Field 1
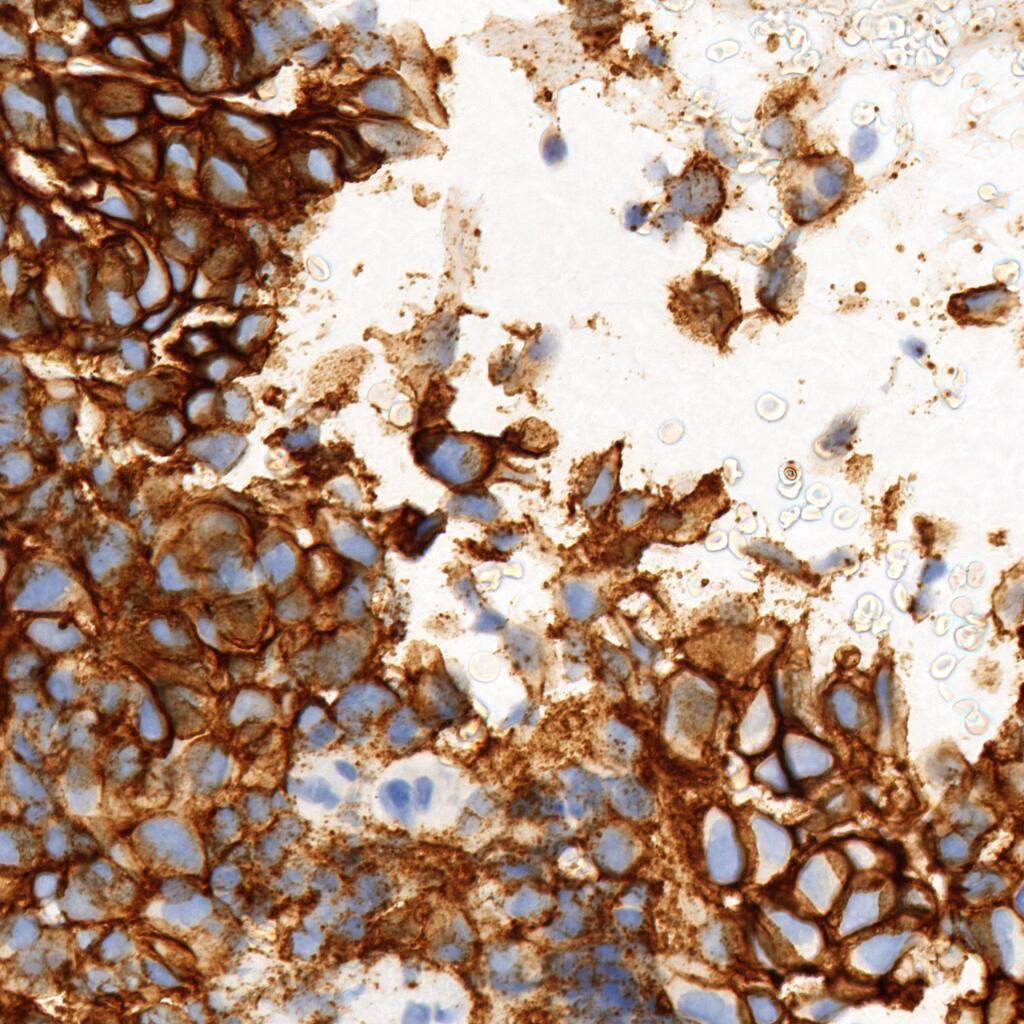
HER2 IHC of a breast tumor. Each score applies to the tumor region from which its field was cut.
HER2 score of the region: 3+
Interpretation: positive
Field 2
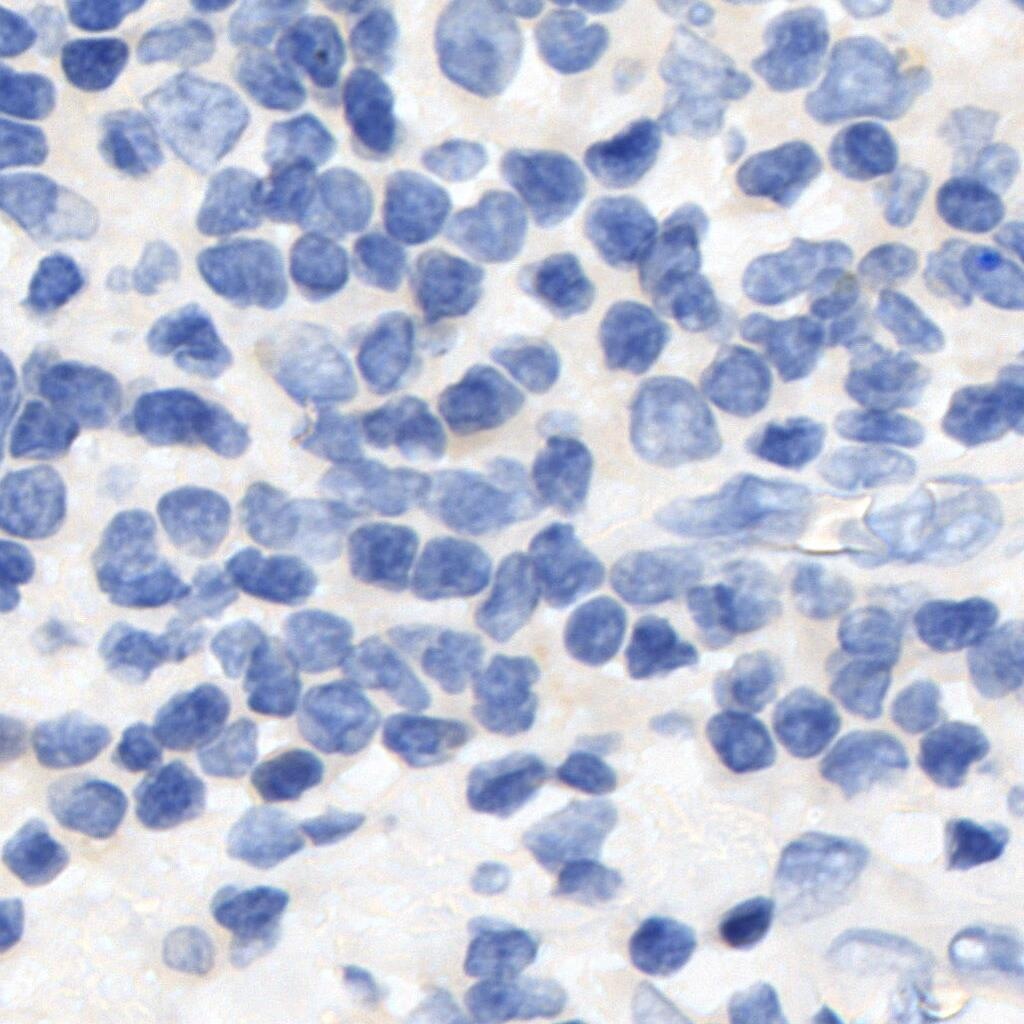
HER2 score of the region: 0
Interpretation: negative
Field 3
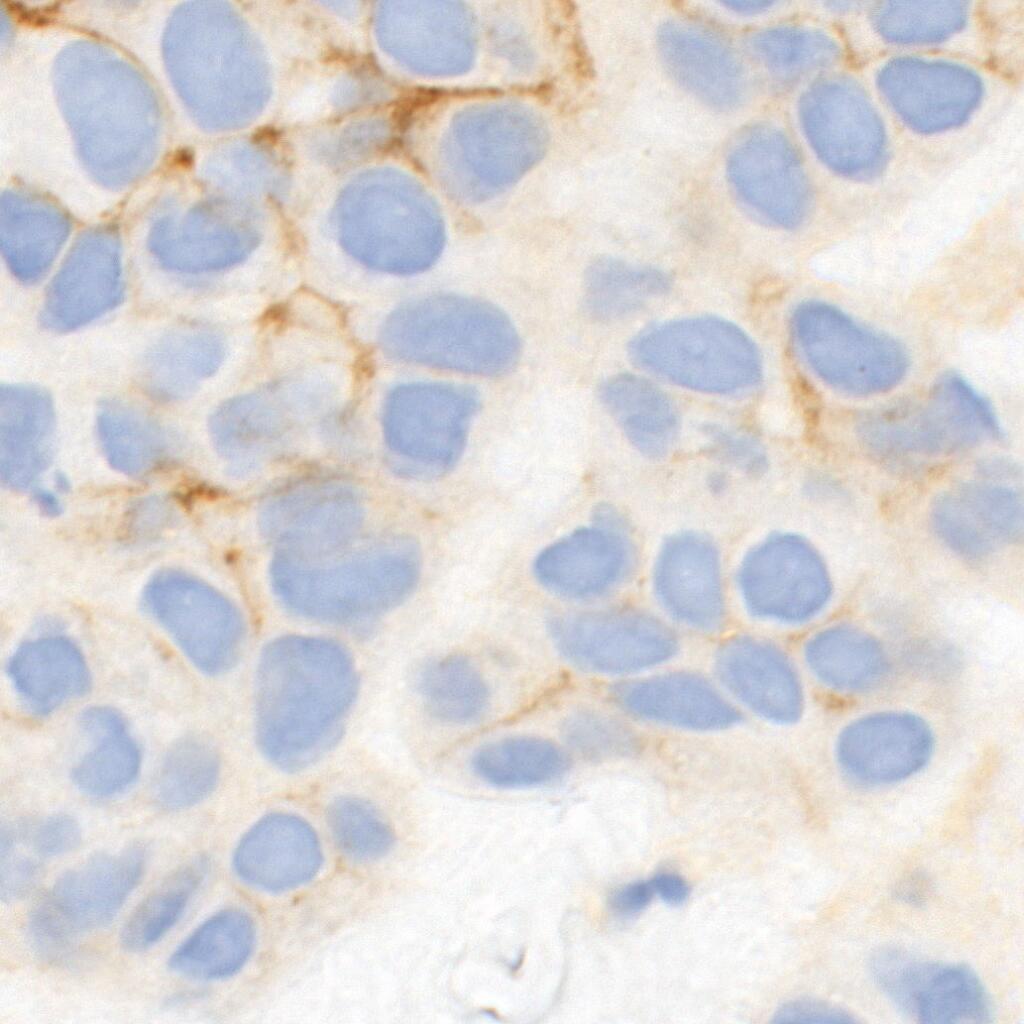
Region's HER2 IHC score: 1+
Interpretation: negative
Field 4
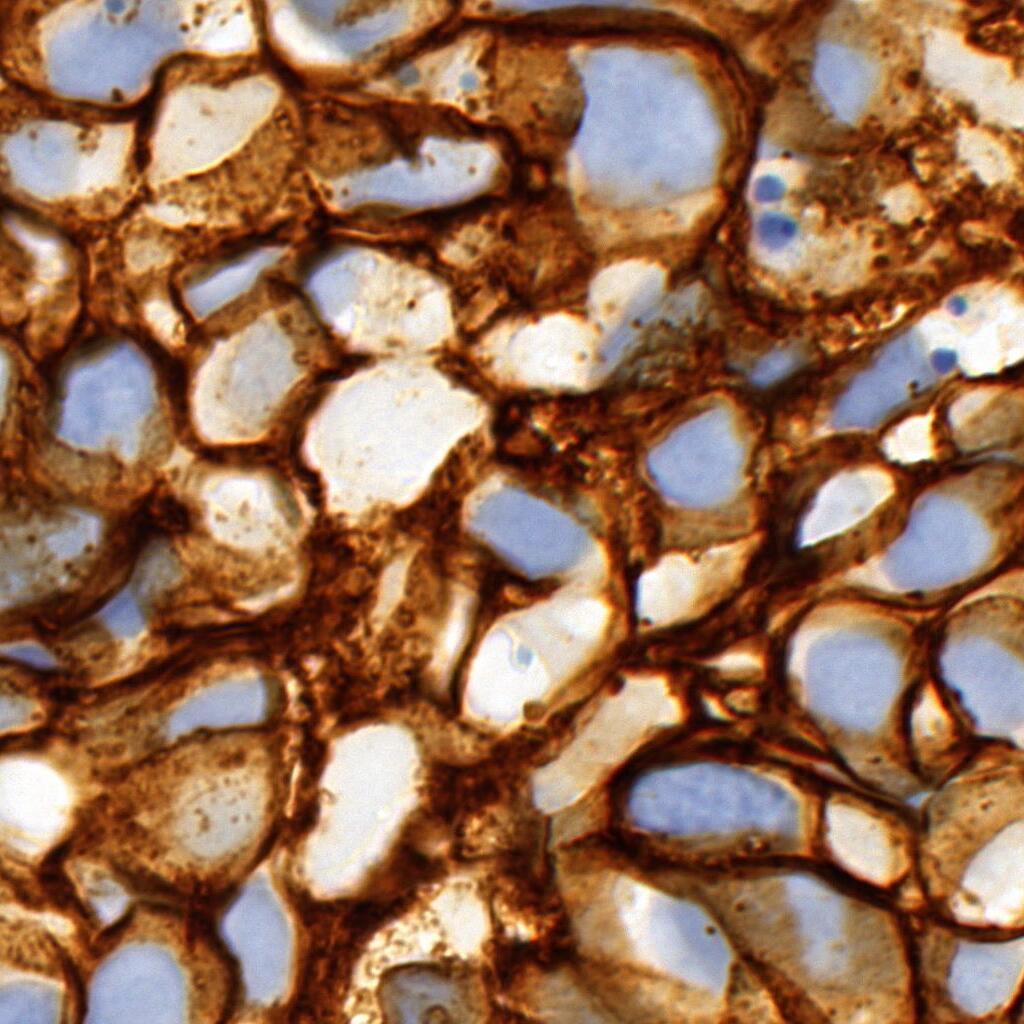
IHC score of the tumor region: 3+
Interpretation: positive